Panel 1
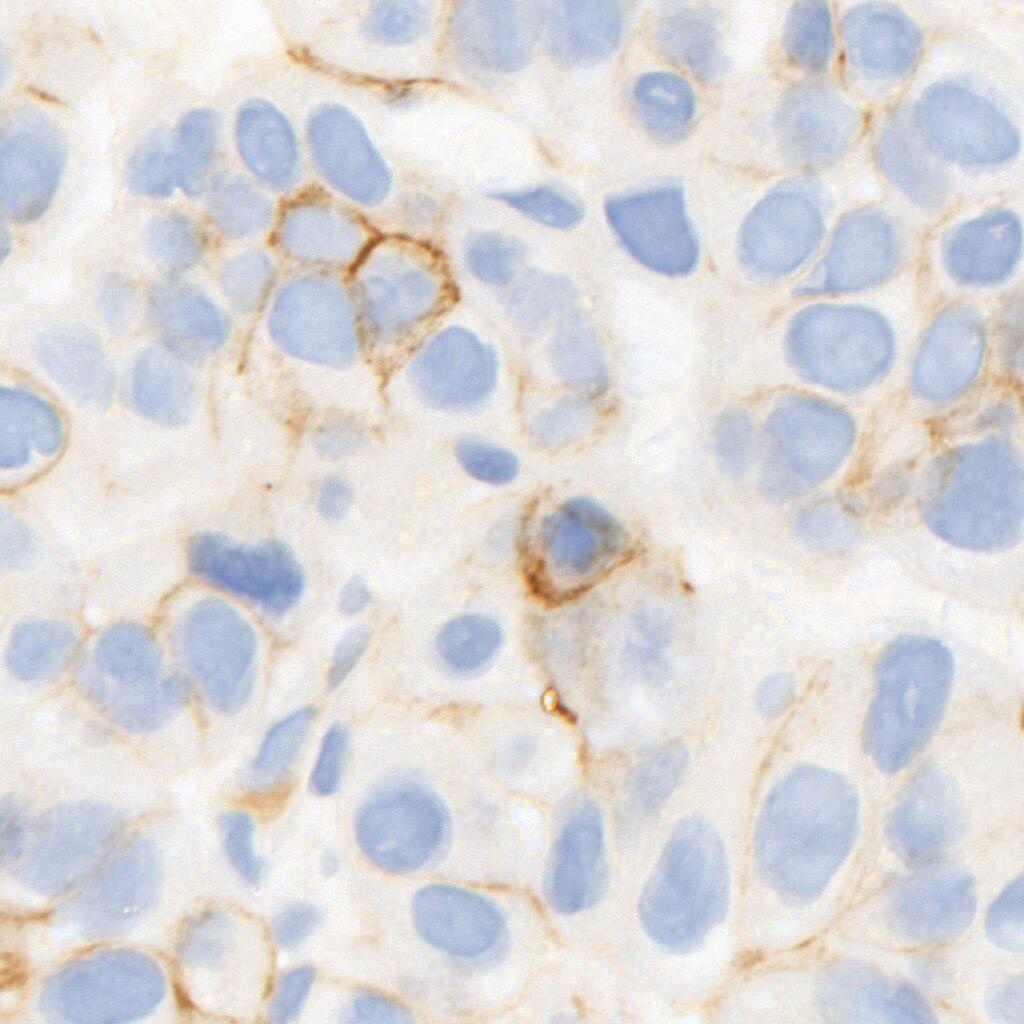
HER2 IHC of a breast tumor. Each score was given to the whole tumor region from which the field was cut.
Region's HER2 IHC score: 1+, negative.
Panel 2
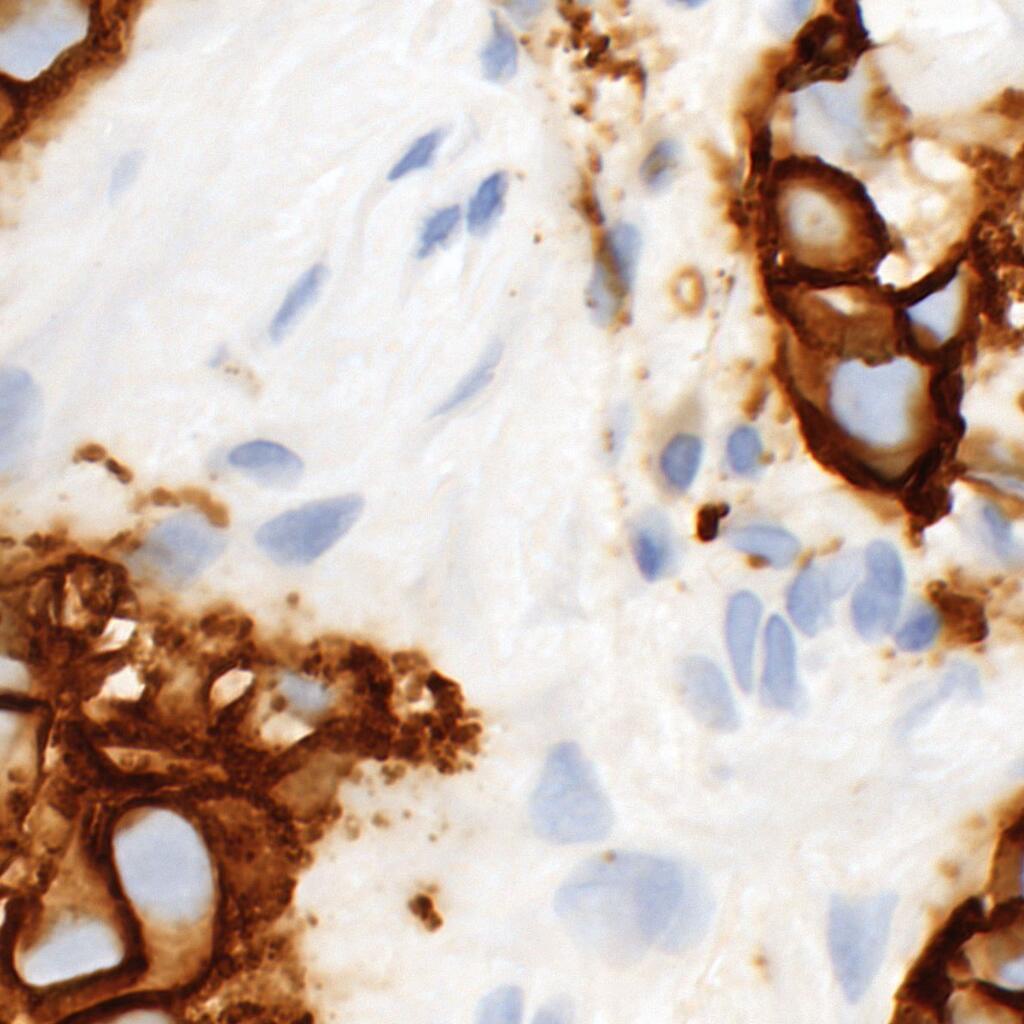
The region scores 3+, which is positive.